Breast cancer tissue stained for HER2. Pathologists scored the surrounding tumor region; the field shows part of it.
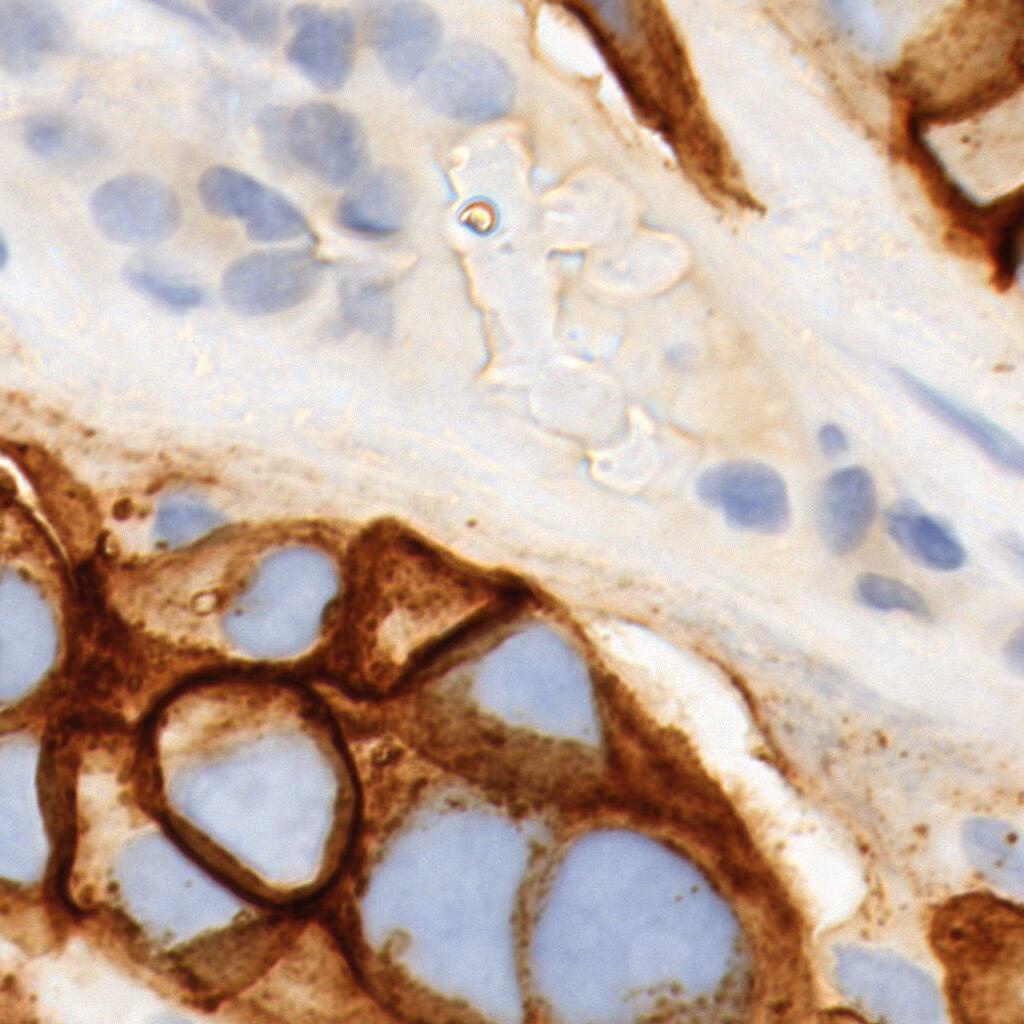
The region scores 3+, which is positive.